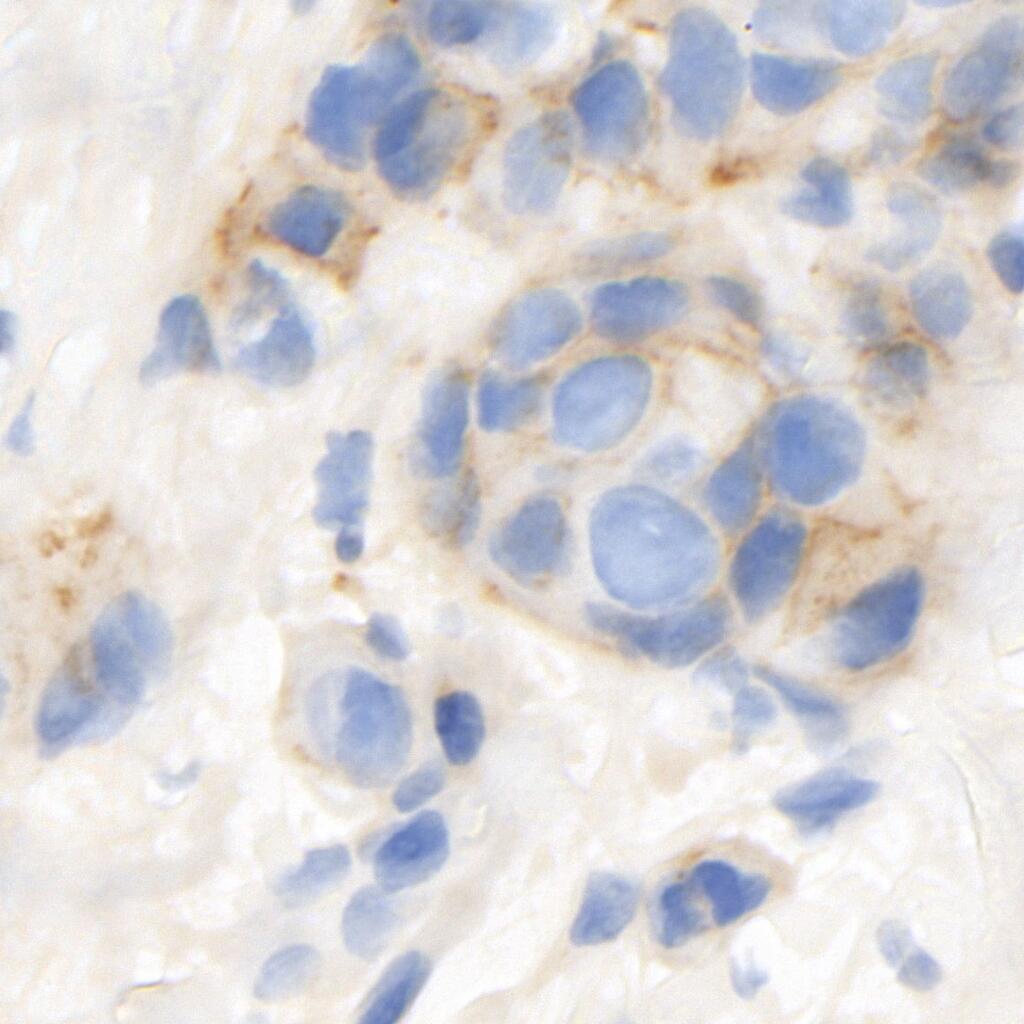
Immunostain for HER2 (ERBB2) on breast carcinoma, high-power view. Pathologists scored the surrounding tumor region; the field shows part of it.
{"region_her2_score": "1+", "interpretation": "negative"}